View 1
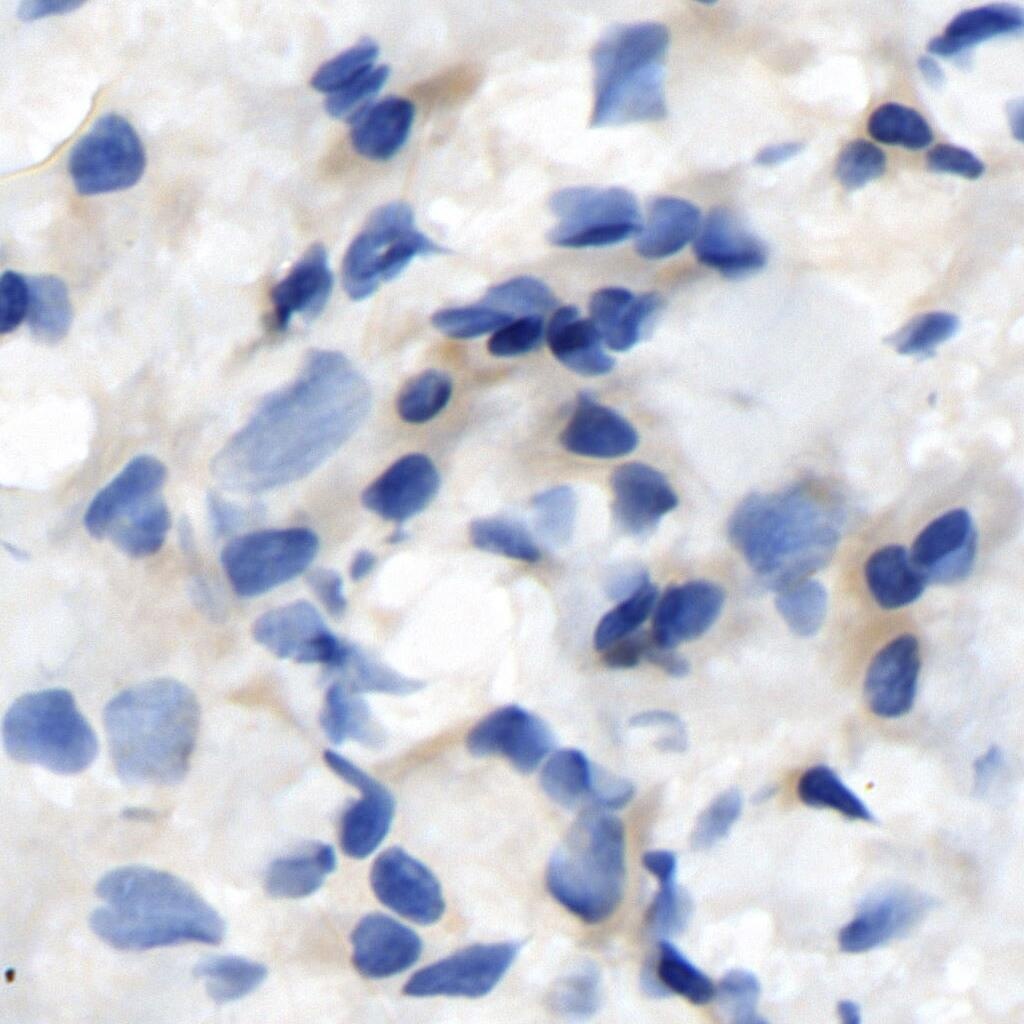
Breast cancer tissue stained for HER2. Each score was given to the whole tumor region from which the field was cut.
The region scores 0, which is negative.
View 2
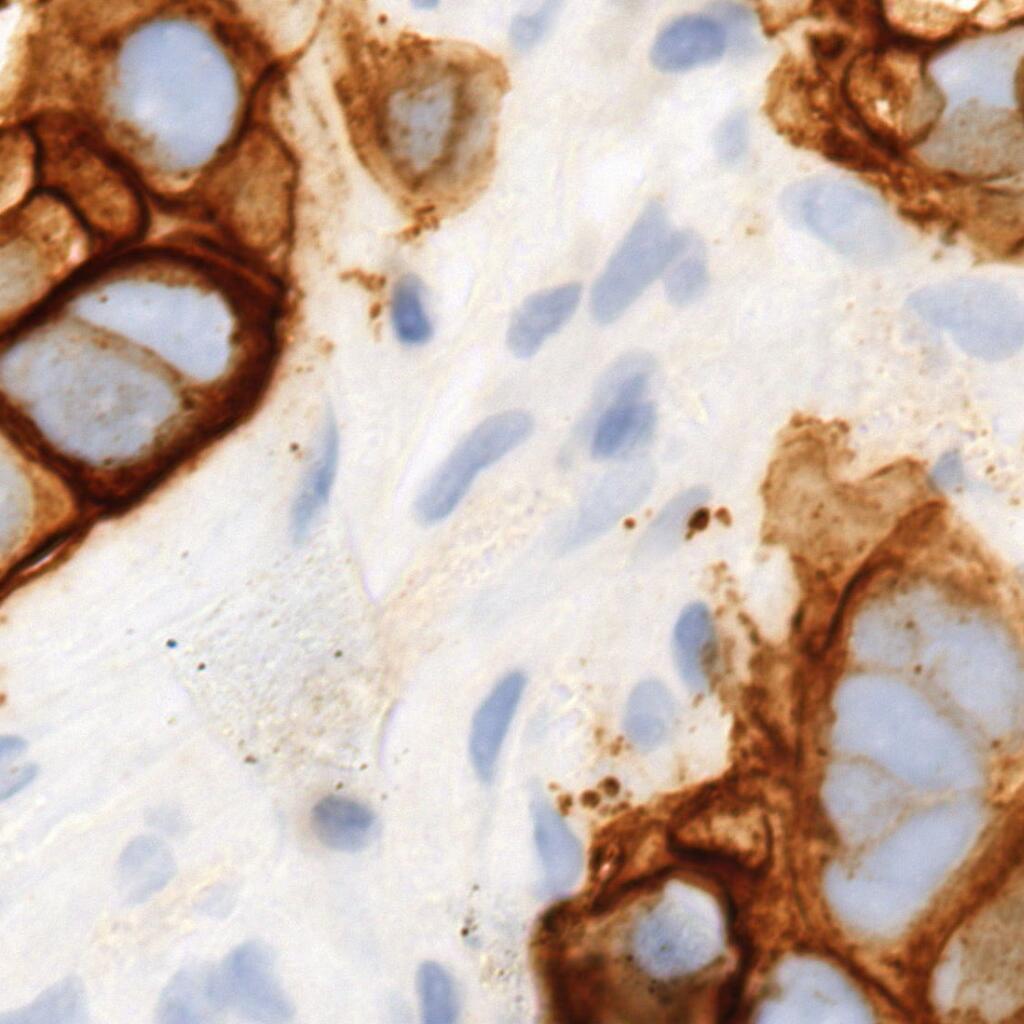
HER2 score of the region: 3+, positive. This score means intense, complete circumferential membrane staining in over 10% of tumor cells.